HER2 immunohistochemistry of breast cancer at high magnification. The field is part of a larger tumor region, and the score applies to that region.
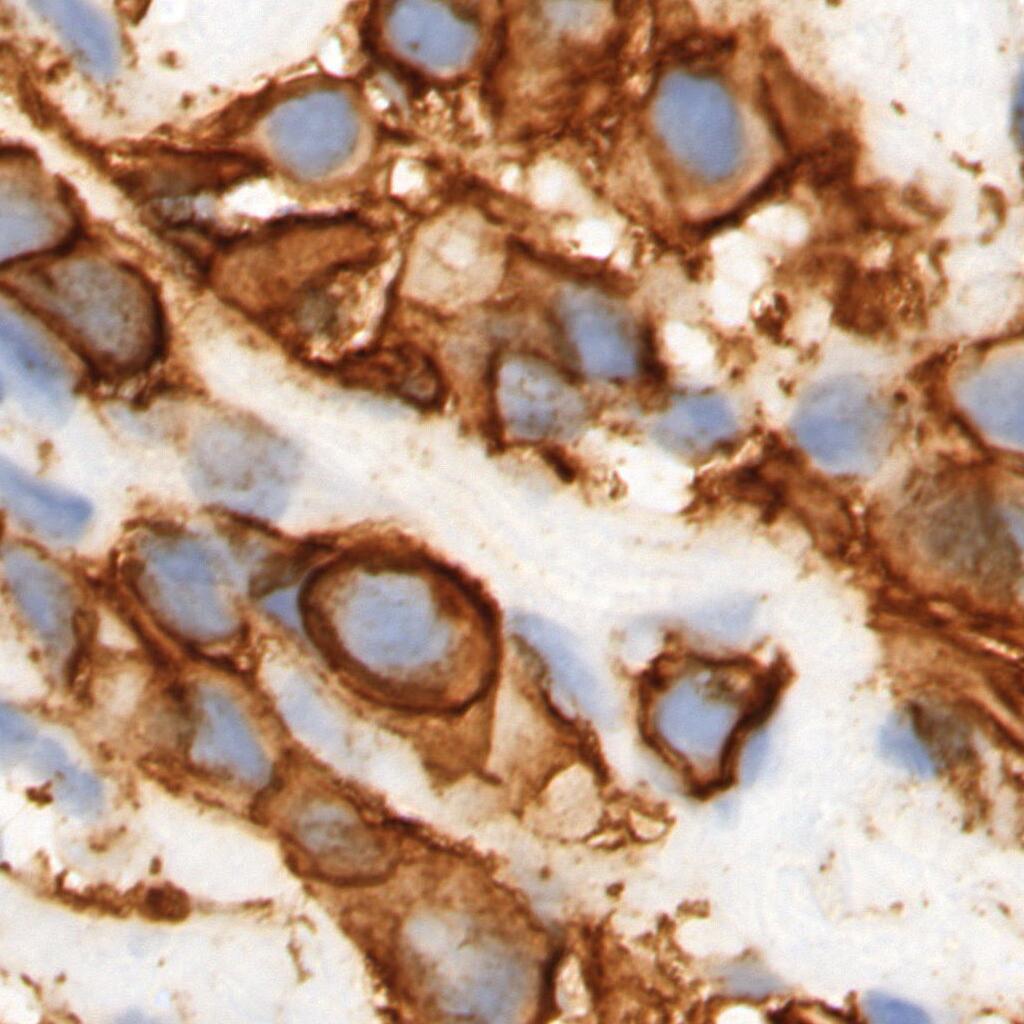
HER2 score of the region: 3+
Interpretation: positive